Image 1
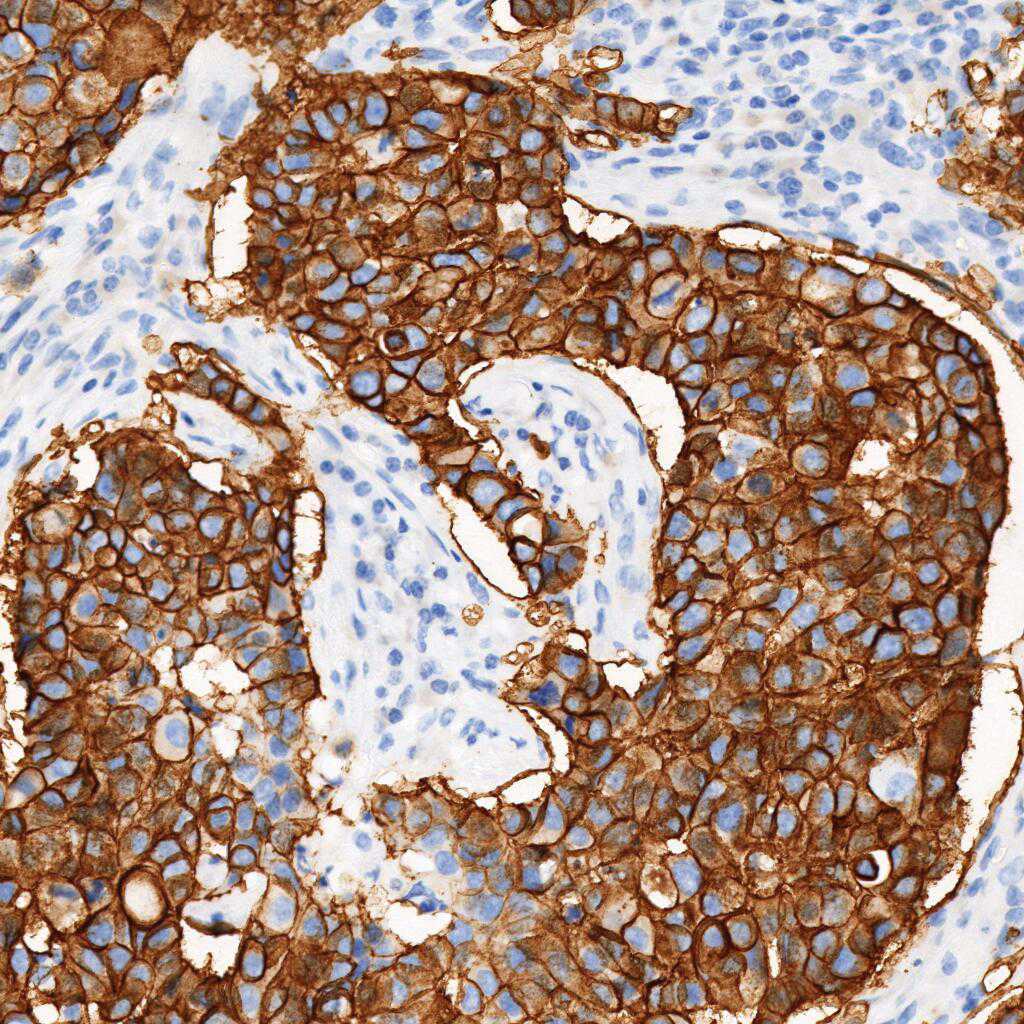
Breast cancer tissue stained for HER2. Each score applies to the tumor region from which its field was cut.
The region scores 3+, a score defined as intense, complete circumferential membrane staining in over 10% of tumor cells. The result is positive.
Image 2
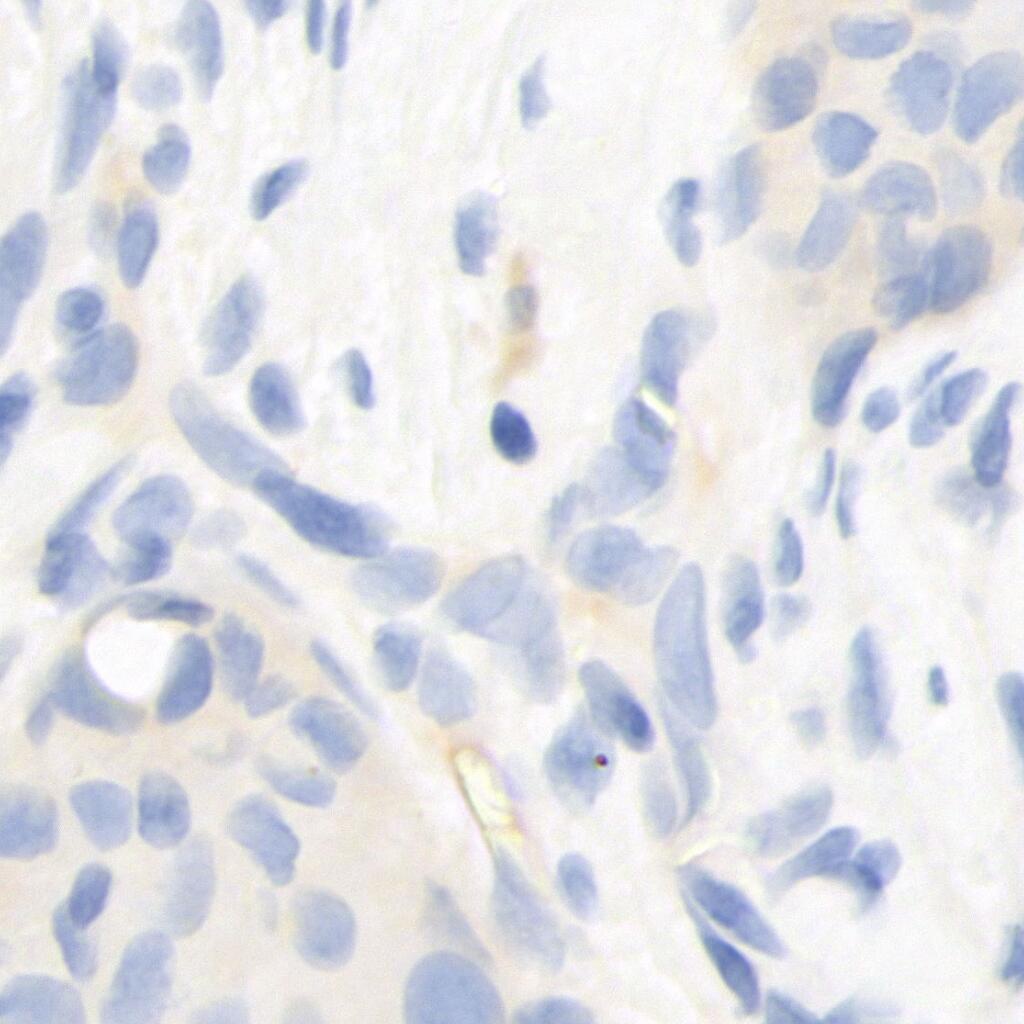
IHC score of the tumor region: 0, negative.
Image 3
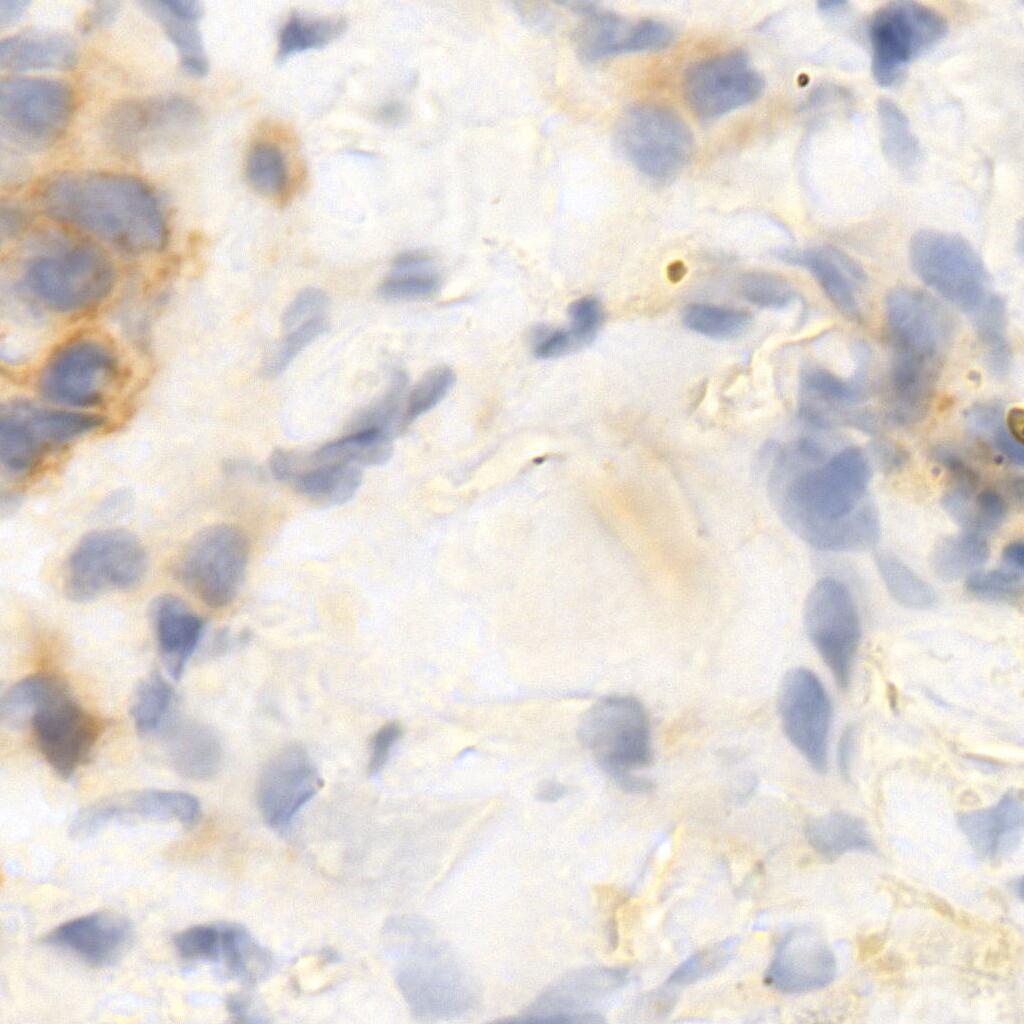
The region scores 1+, which is negative.